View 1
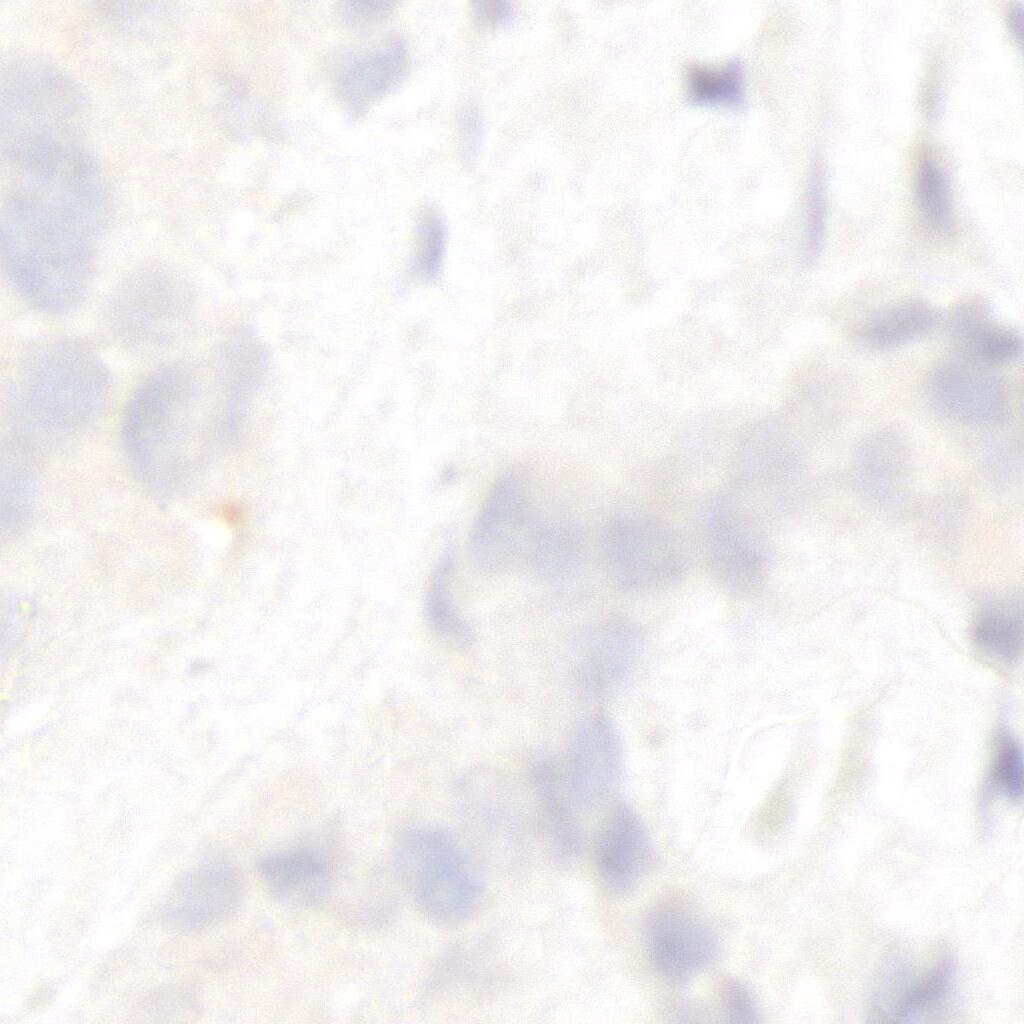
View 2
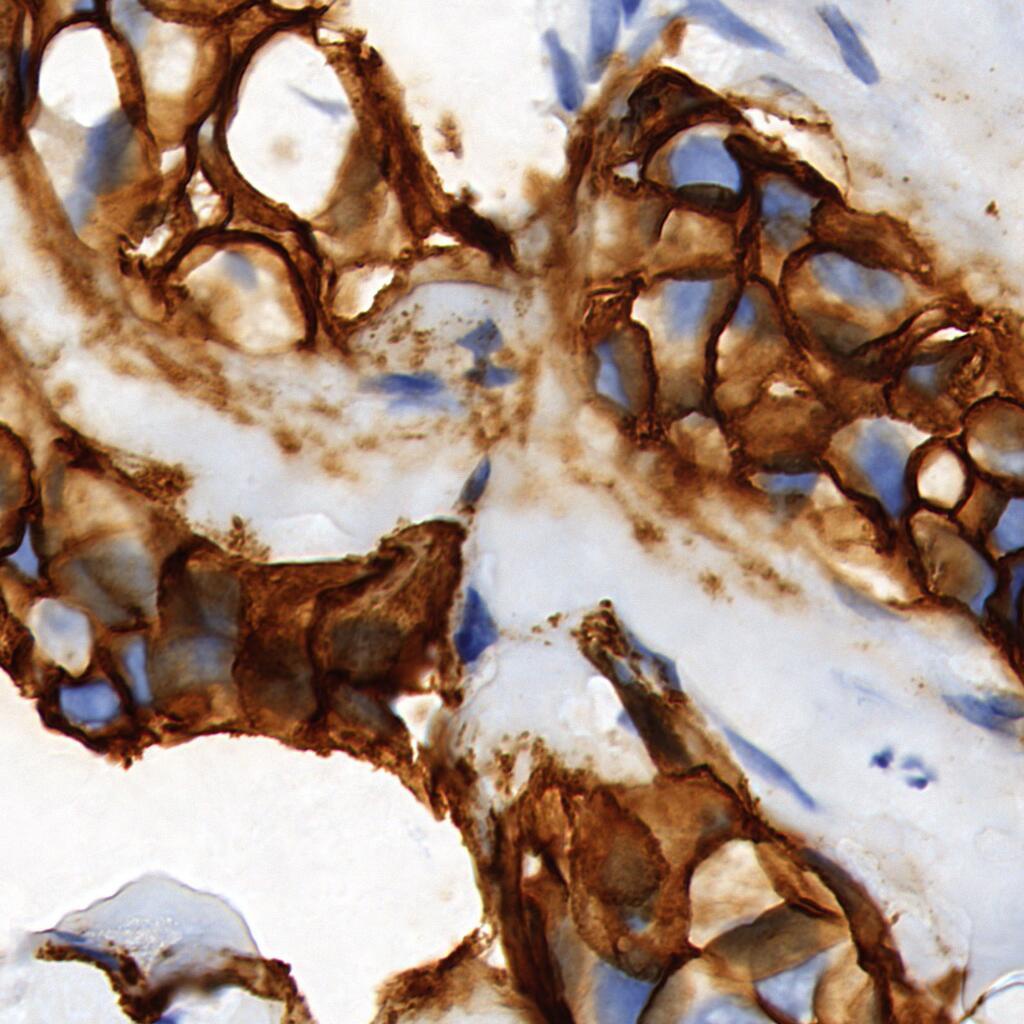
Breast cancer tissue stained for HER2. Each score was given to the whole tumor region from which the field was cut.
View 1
The region is negative for HER2 by immunohistochemistry (score 0). One field does not decide a patient's score, which is read over all tumor cells in the specimen.
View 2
HER2 score of the region: 3+ (positive).